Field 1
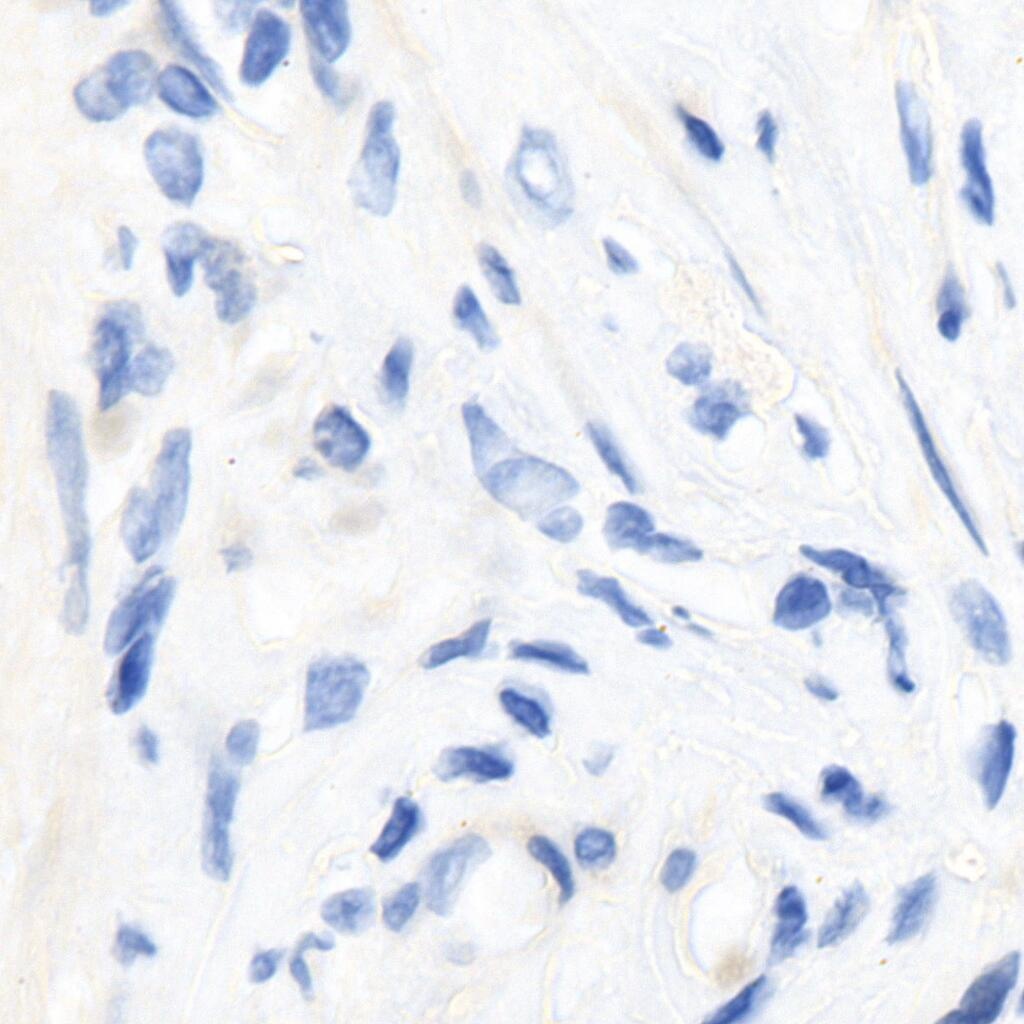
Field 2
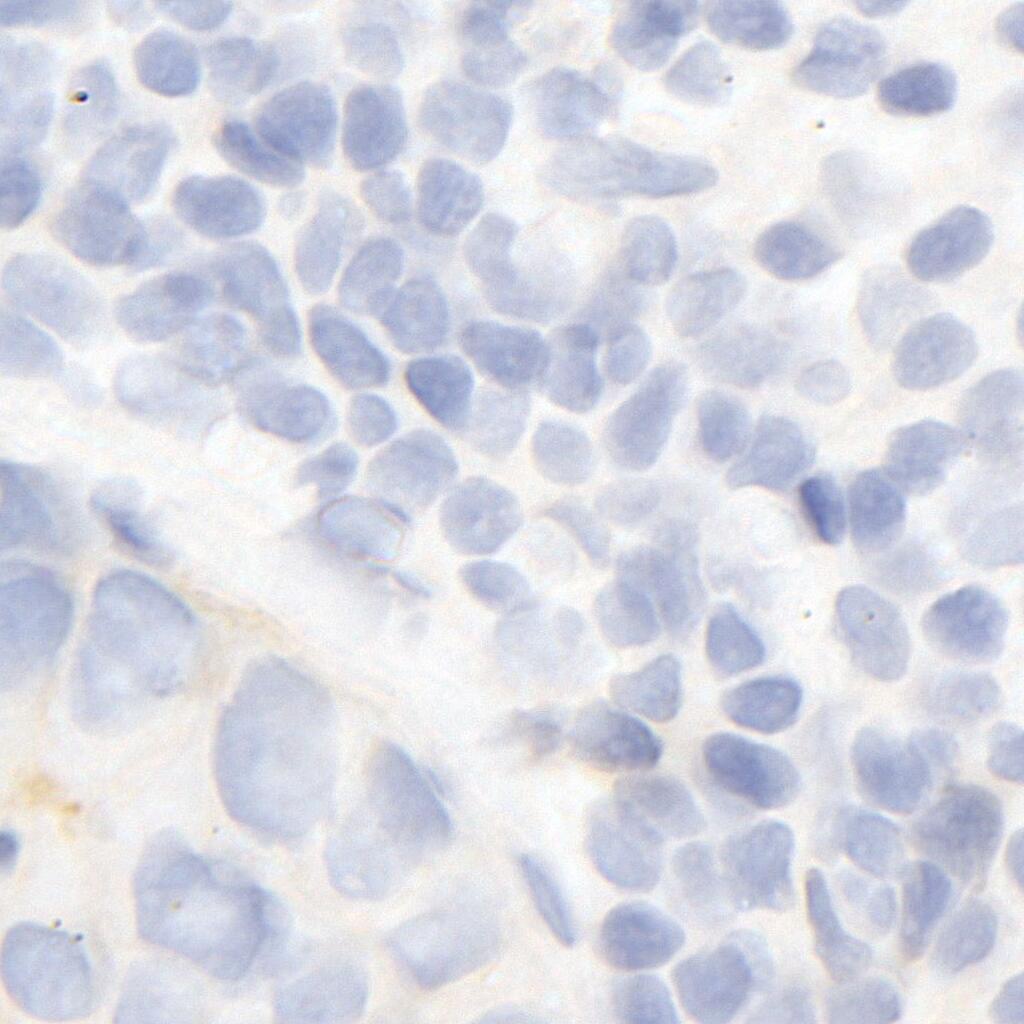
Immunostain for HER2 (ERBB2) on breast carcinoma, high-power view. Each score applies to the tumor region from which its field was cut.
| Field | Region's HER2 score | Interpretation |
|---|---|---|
| 1 | 0 | negative |
| 2 | 0 | negative |